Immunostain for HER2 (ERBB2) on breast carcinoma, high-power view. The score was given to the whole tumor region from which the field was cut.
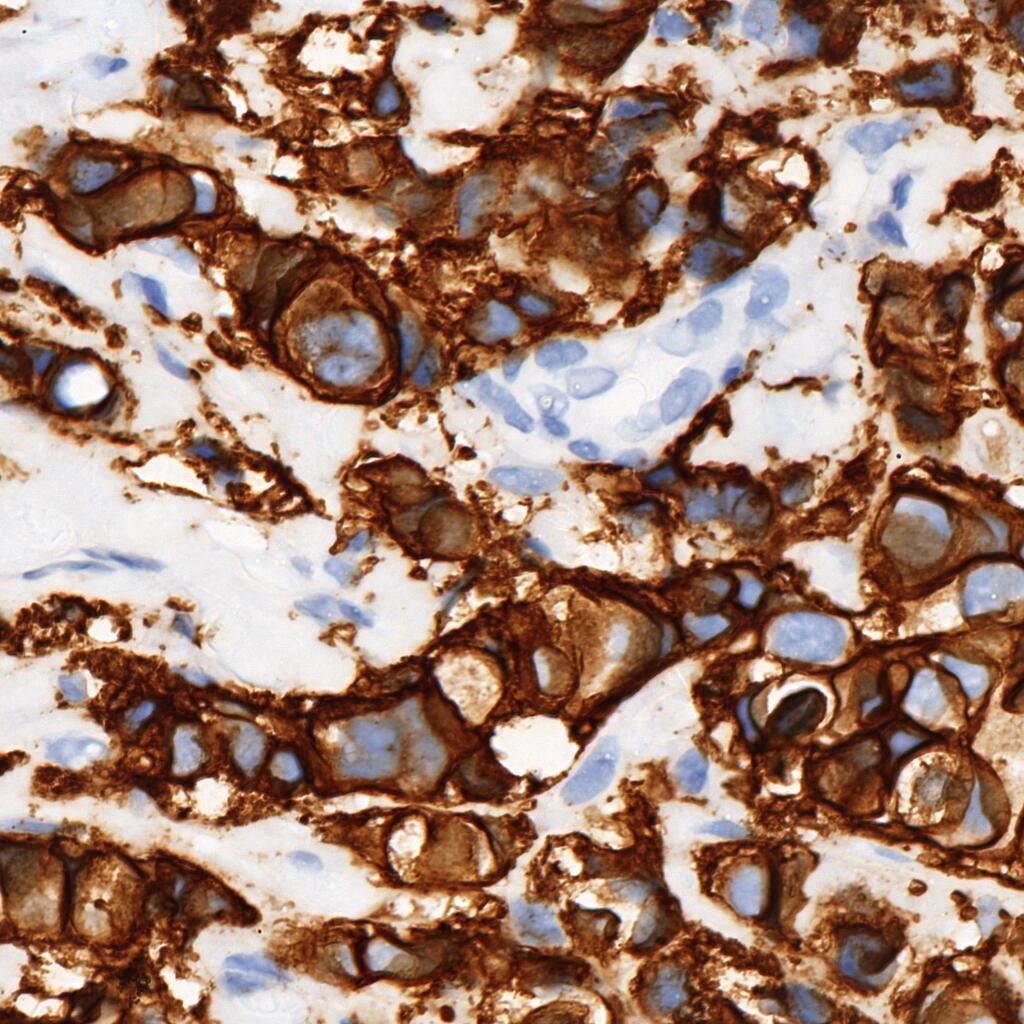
HER2 score of the region: 3+
Interpretation: positive